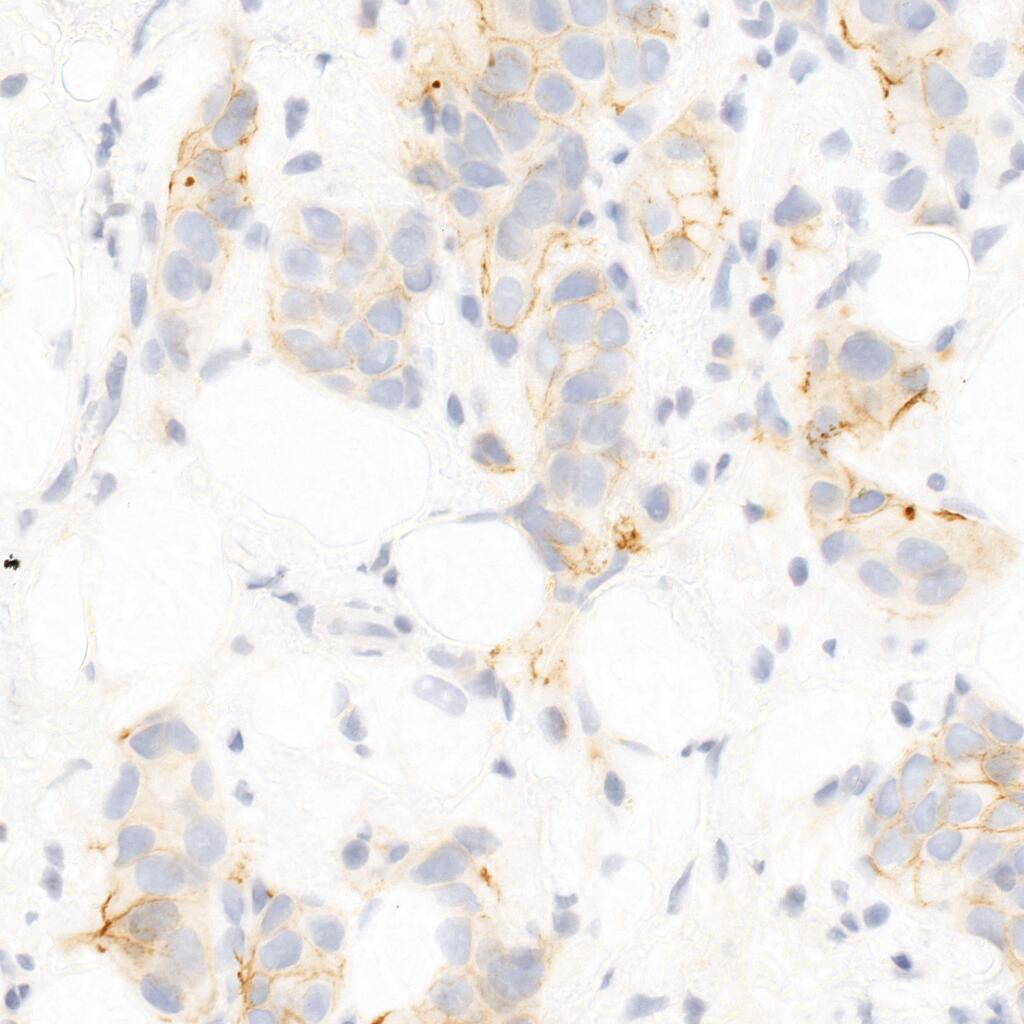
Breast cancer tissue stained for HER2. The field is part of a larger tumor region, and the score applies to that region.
The region scores 1+, a score defined as faint or weak, incomplete membrane staining. The result is negative.